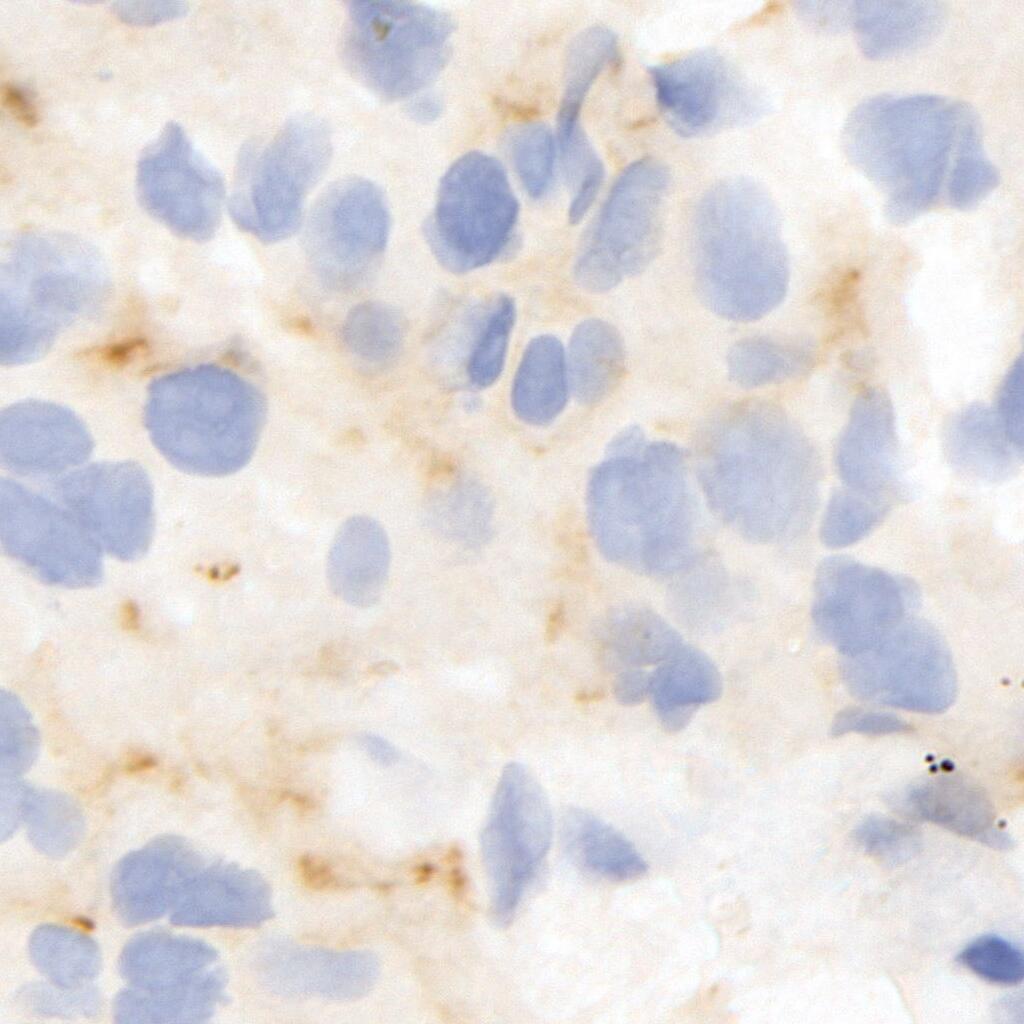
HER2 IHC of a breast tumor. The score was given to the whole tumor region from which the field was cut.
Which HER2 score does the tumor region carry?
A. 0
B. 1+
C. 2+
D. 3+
B. 1+